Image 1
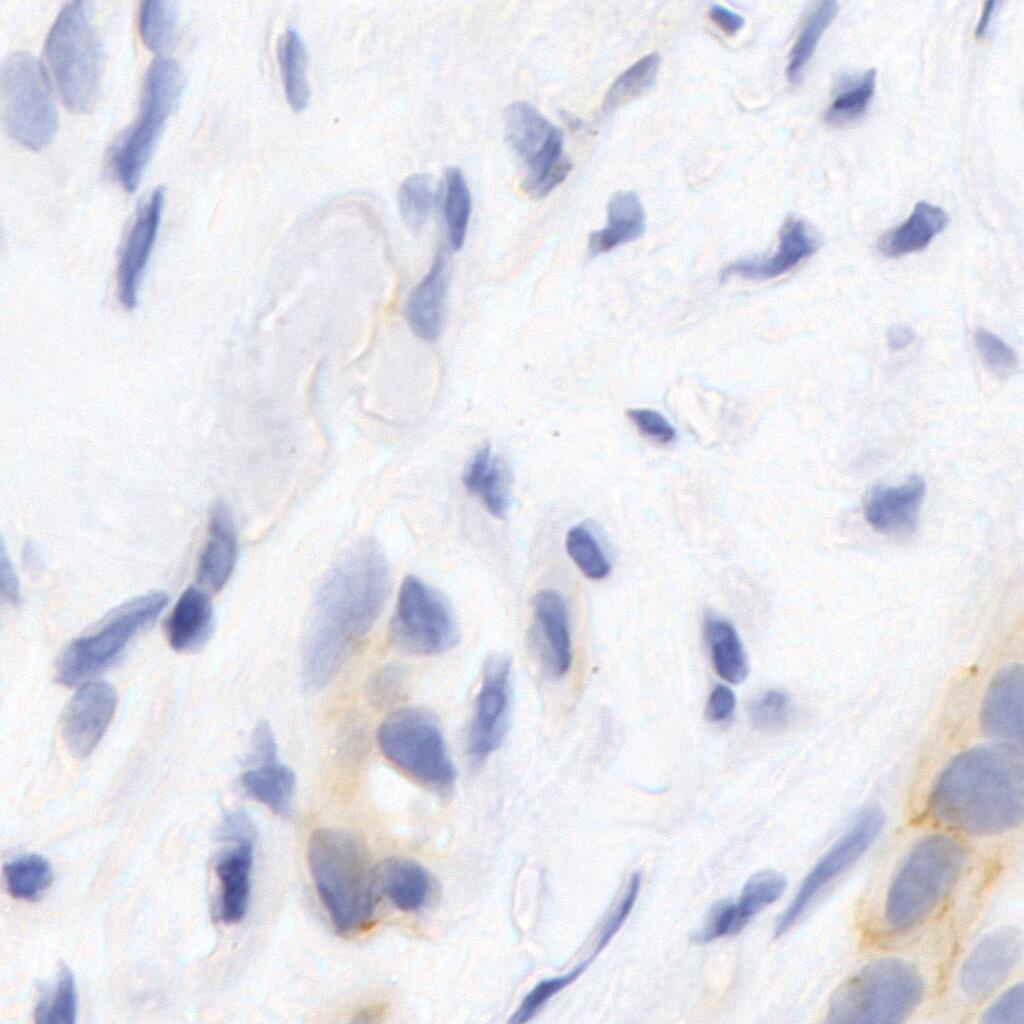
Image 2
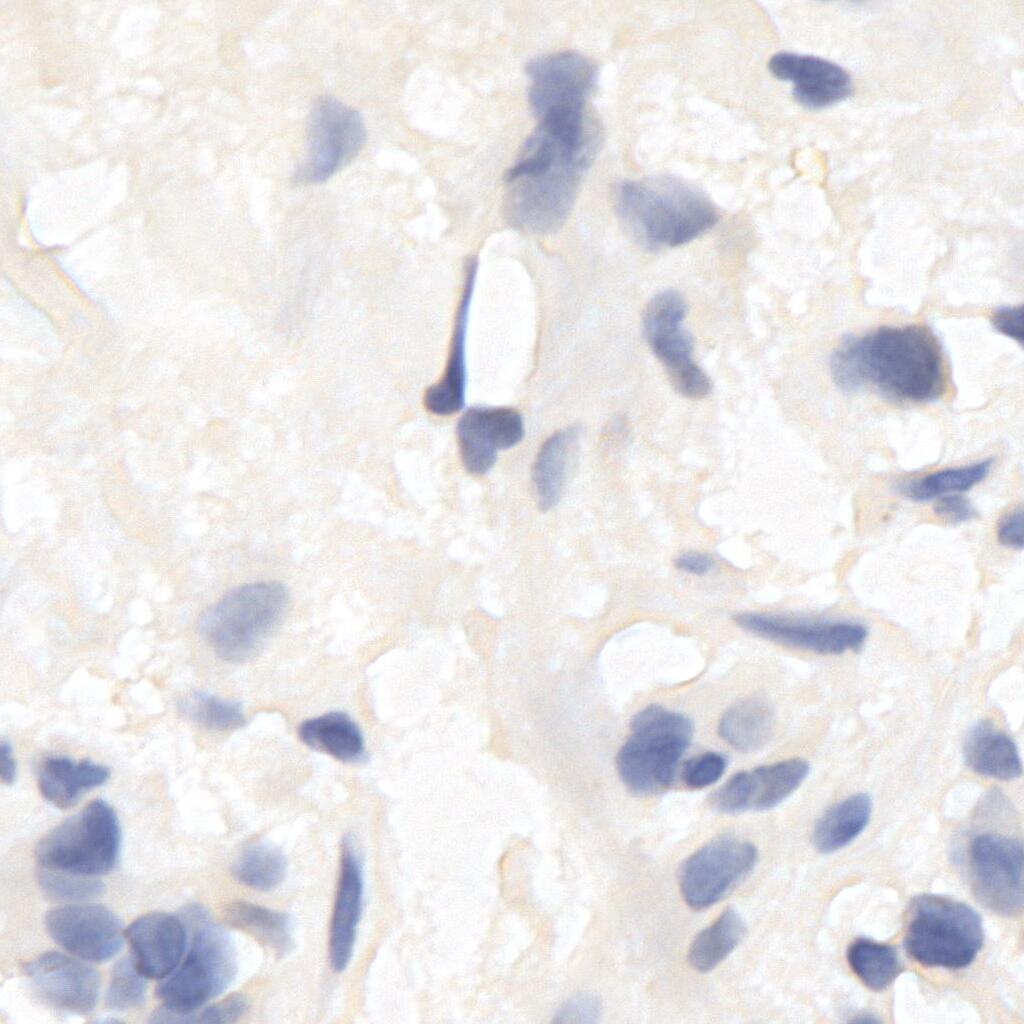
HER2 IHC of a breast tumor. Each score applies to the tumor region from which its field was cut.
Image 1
The region scores 0, which is negative.
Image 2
The region is negative for HER2 by immunohistochemistry (score 0).